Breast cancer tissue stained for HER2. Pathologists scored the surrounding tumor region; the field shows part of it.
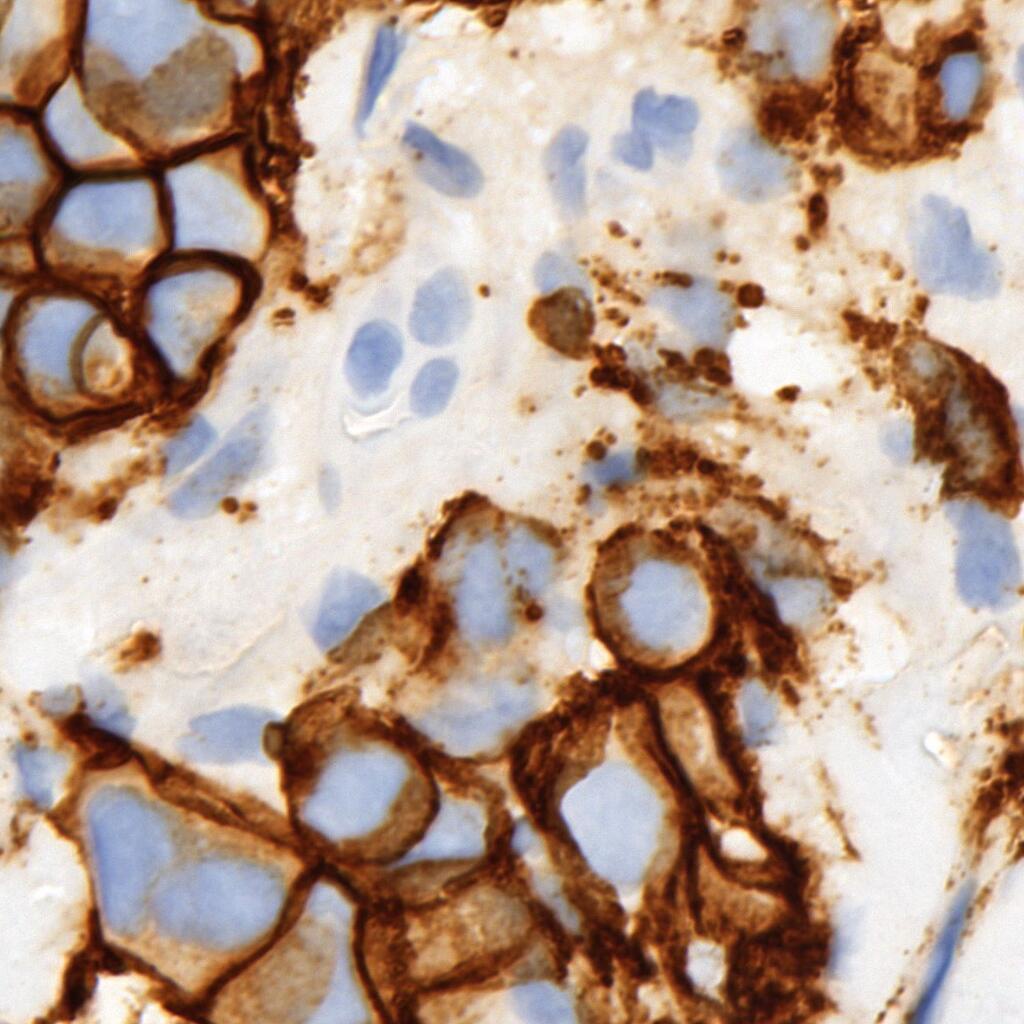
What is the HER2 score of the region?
IHC score of the tumor region: 3+ (positive).